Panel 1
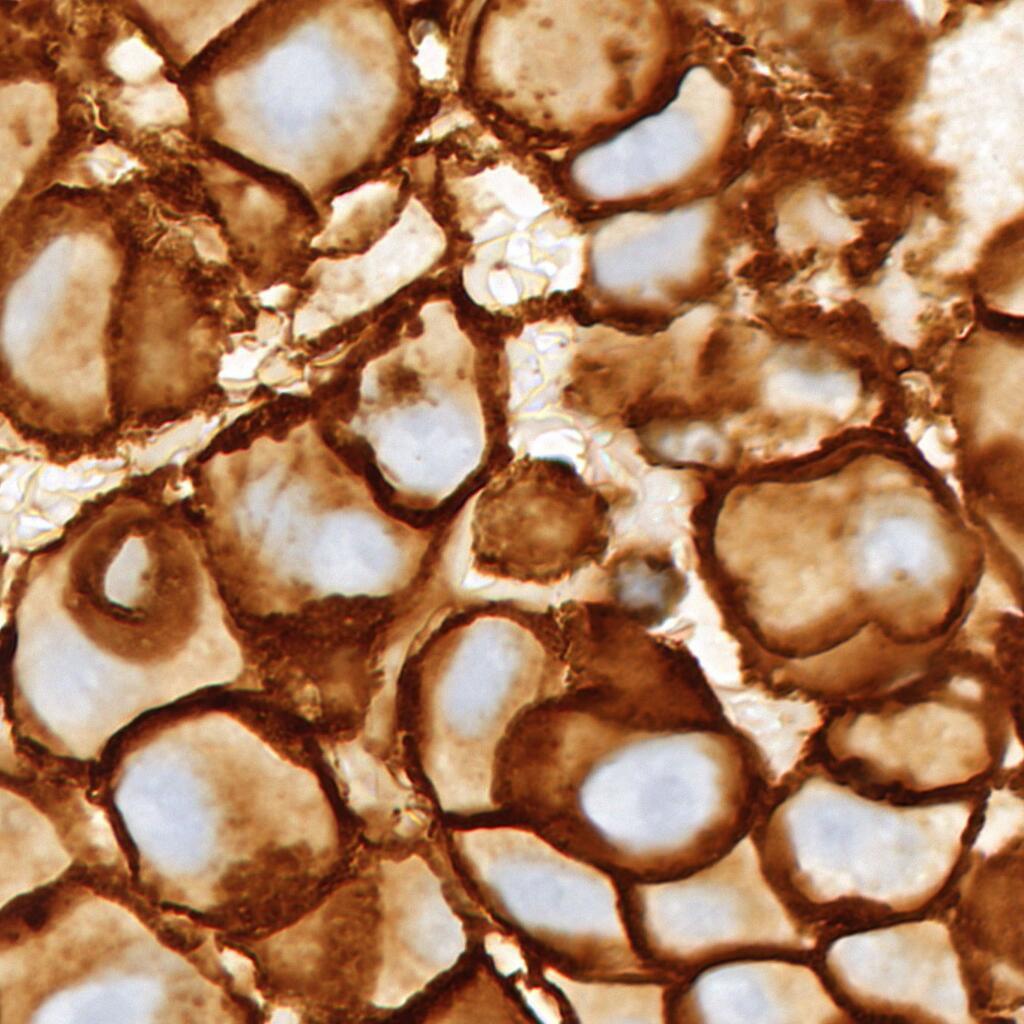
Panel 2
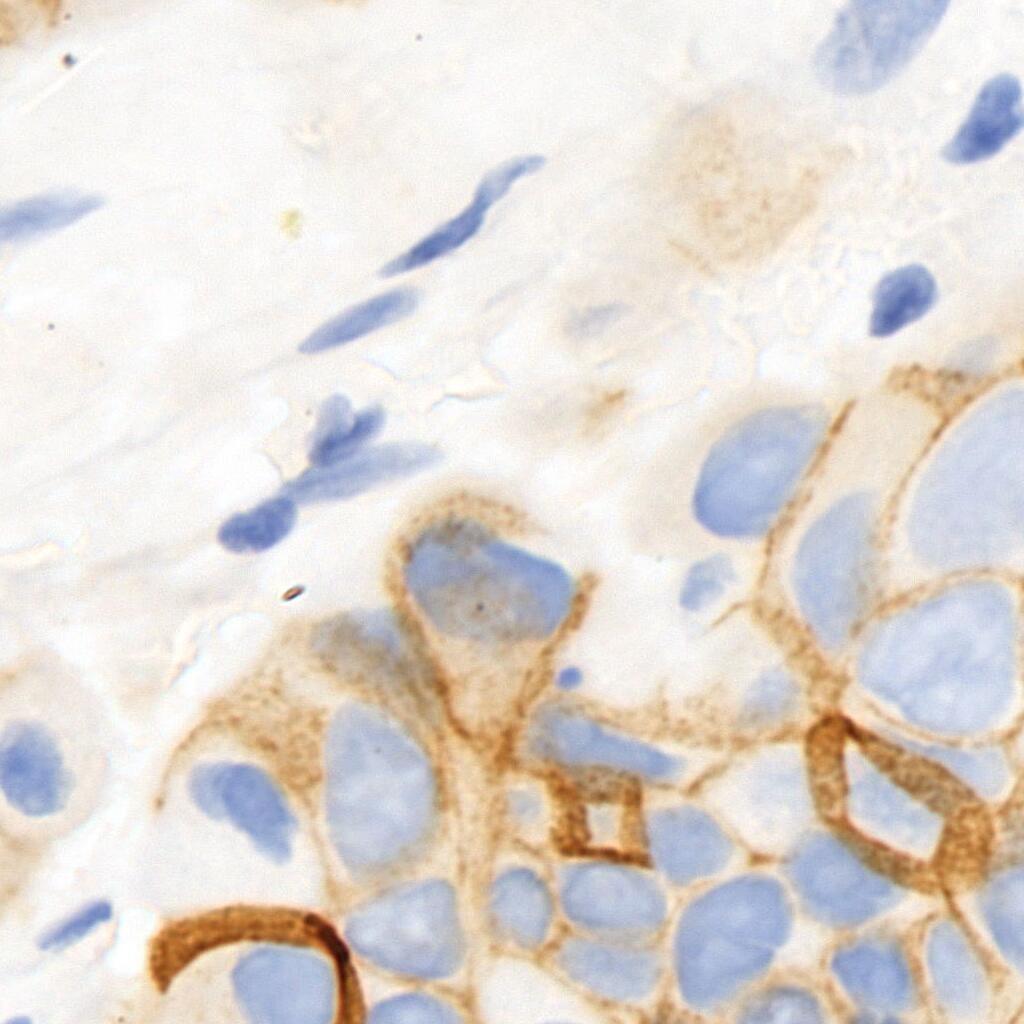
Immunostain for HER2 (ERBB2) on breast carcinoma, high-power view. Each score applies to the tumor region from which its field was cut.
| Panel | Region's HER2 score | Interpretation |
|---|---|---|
| 1 | 3+ | positive |
| 2 | 2+ | equivocal |